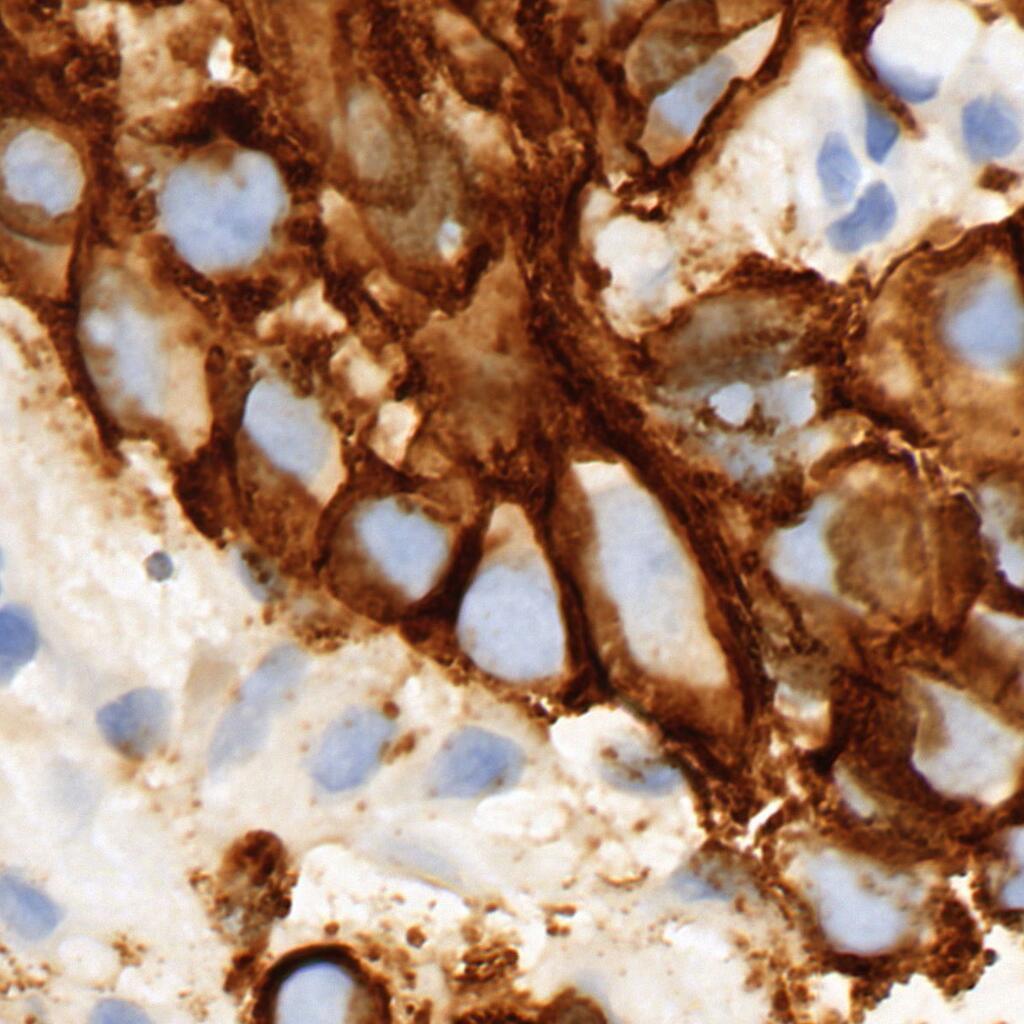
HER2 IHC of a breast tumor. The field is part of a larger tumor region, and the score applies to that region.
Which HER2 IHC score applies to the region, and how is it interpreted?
The region scores 3+, which is positive.